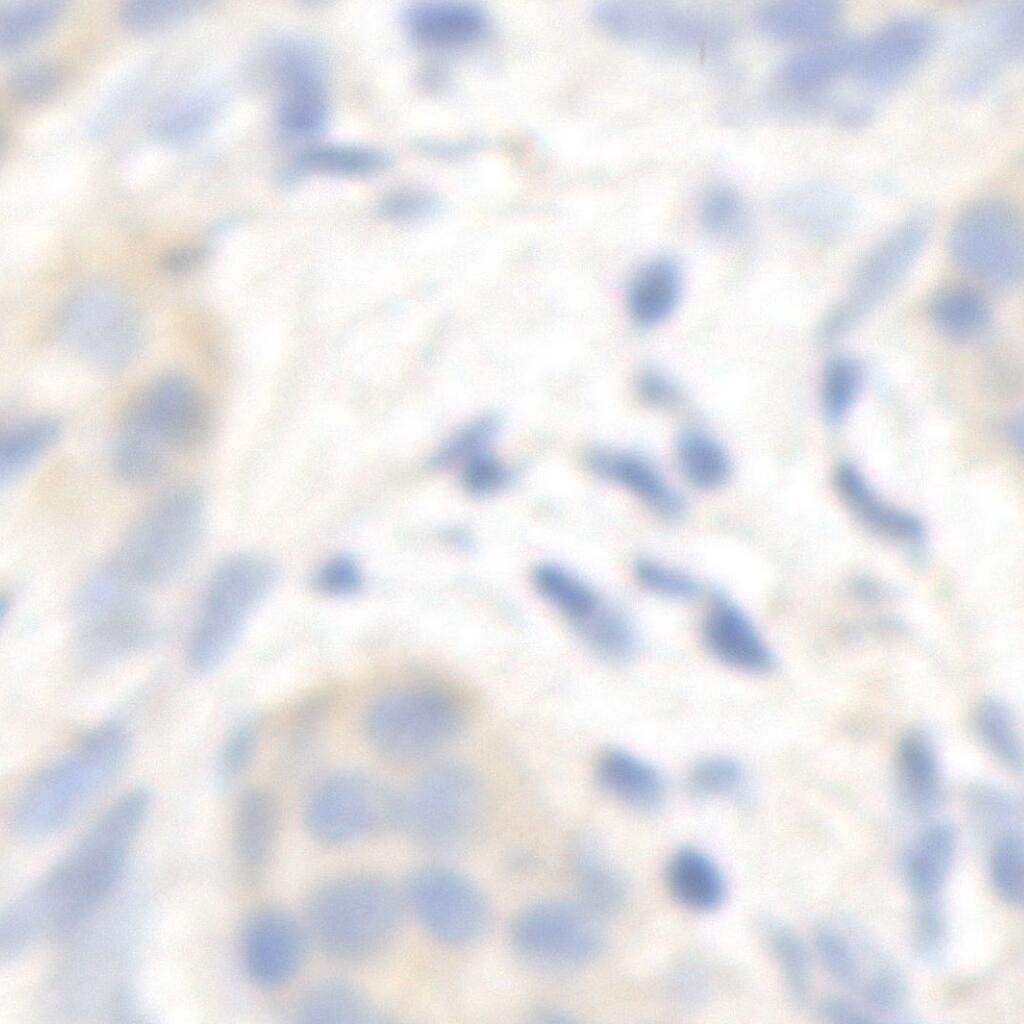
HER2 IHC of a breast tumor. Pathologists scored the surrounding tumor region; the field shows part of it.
HER2 score of the region: 0
Interpretation: negative